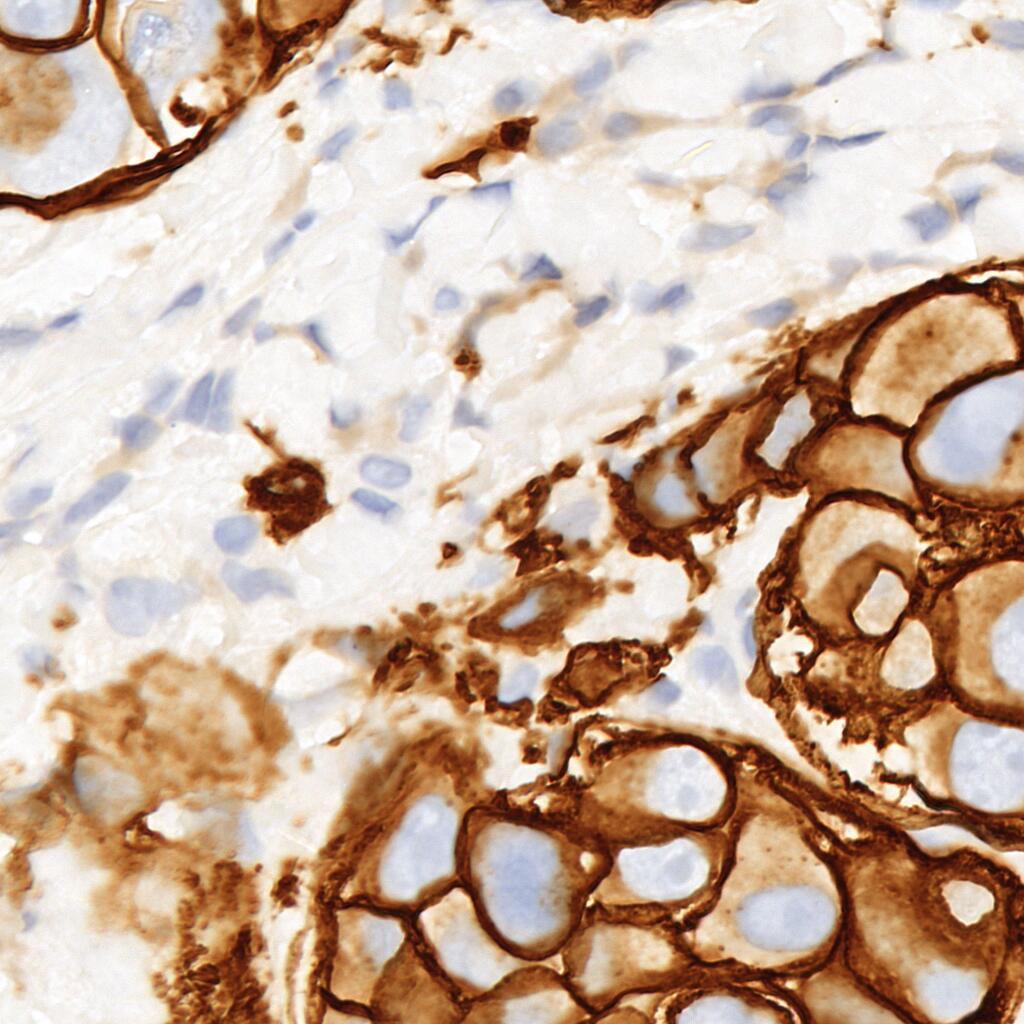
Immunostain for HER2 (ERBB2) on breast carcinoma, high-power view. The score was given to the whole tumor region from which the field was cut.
Region's HER2 IHC score: 3+, positive.